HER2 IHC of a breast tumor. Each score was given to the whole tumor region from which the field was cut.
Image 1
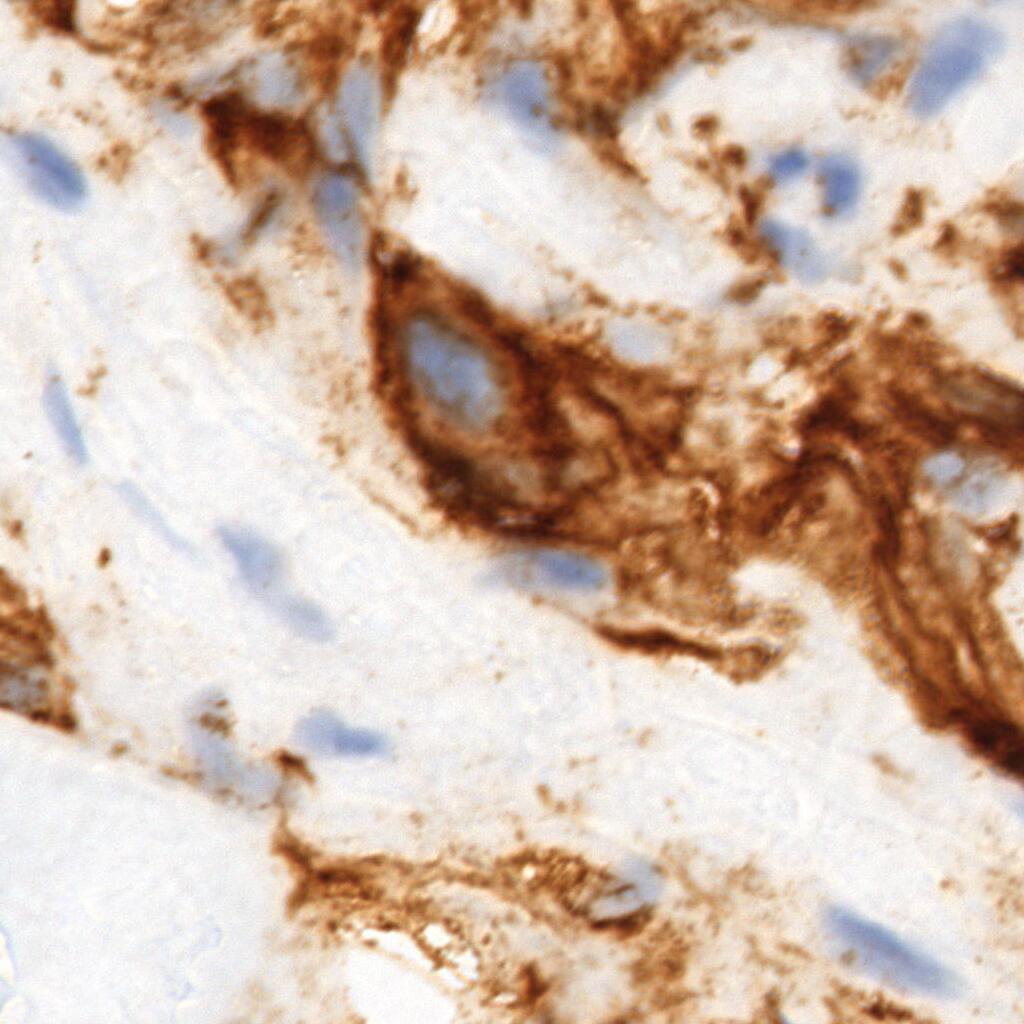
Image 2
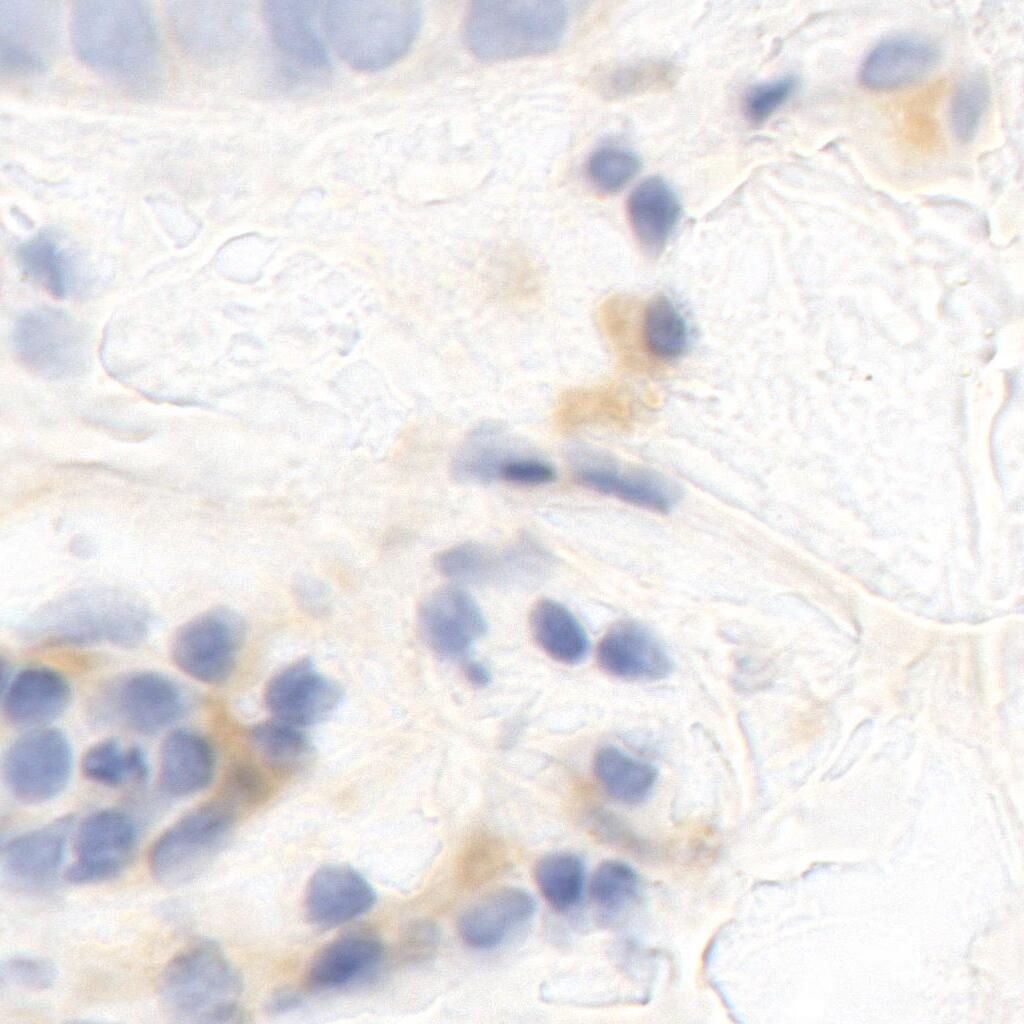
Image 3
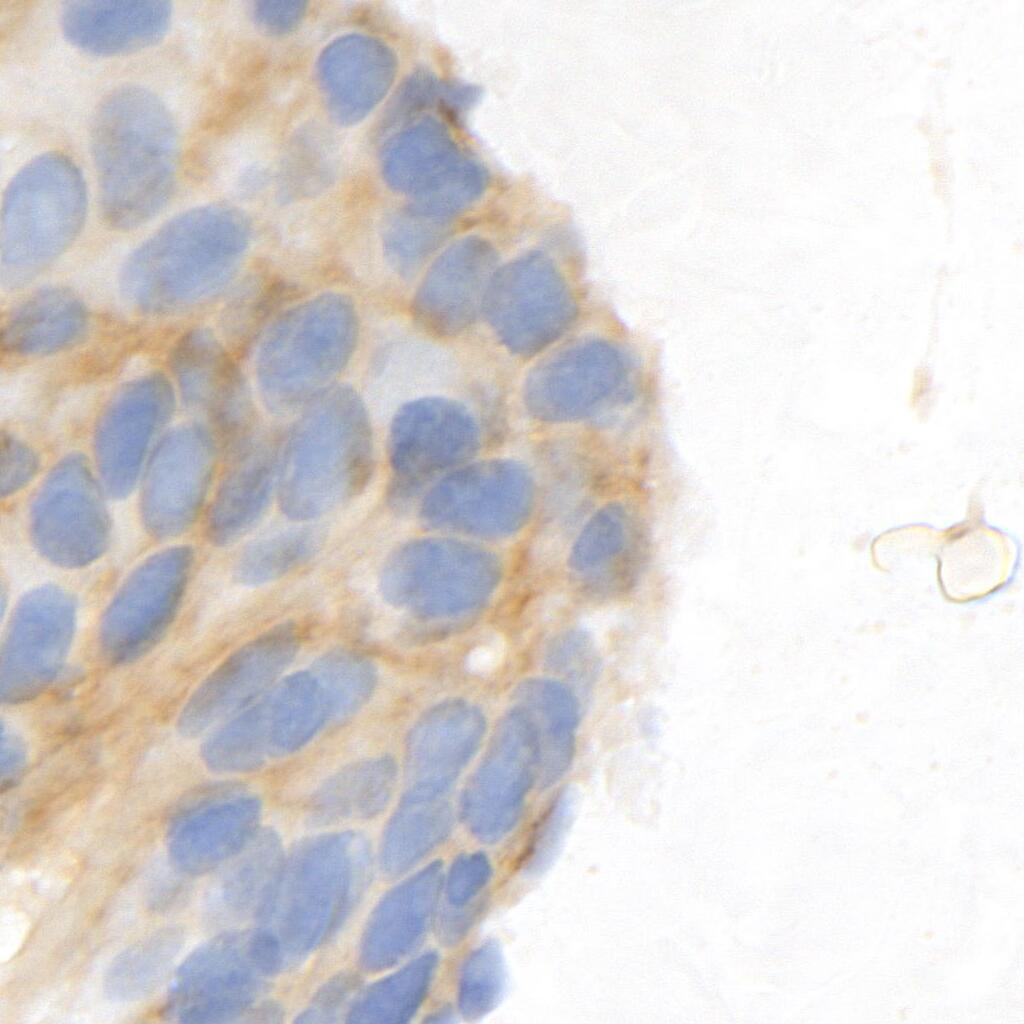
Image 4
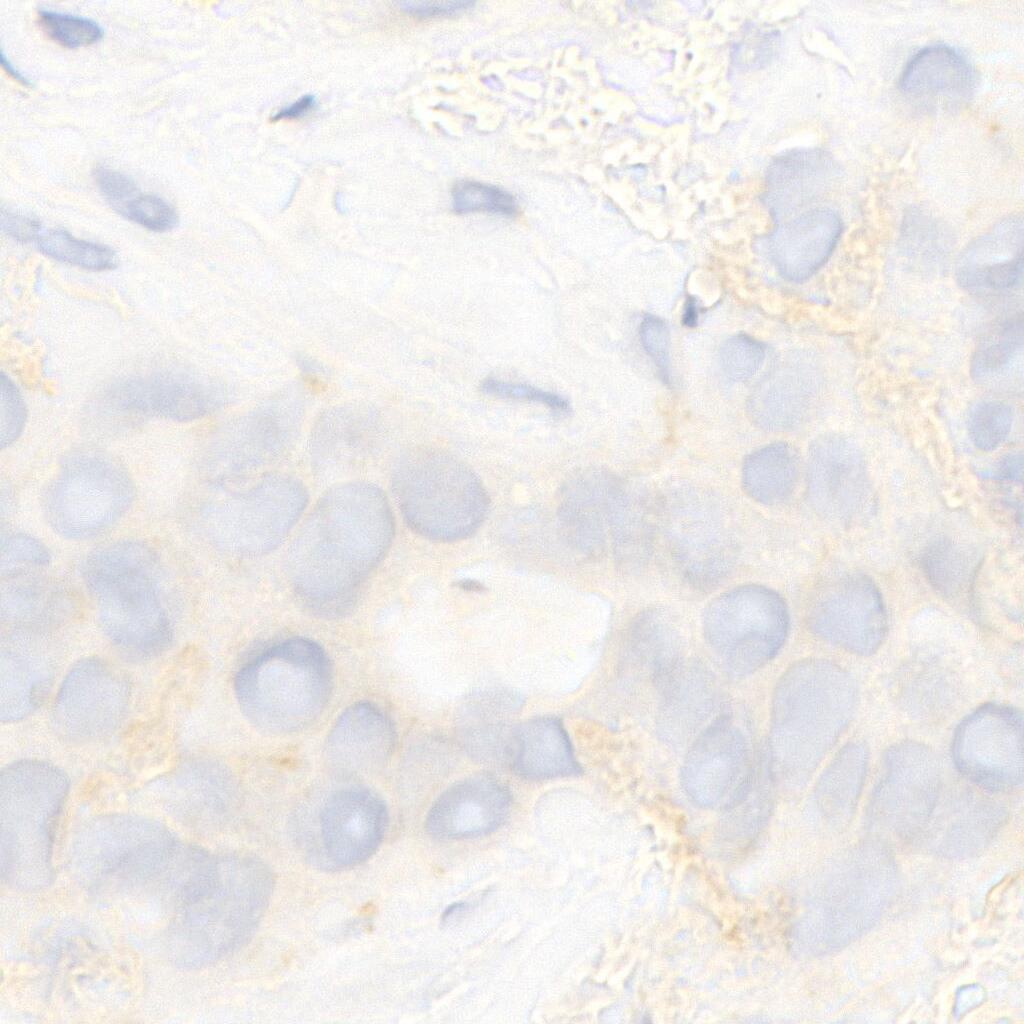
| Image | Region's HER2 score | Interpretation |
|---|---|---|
| 1 | 3+ | positive |
| 2 | 0 | negative |
| 3 | 1+ | negative |
| 4 | 0 | negative |